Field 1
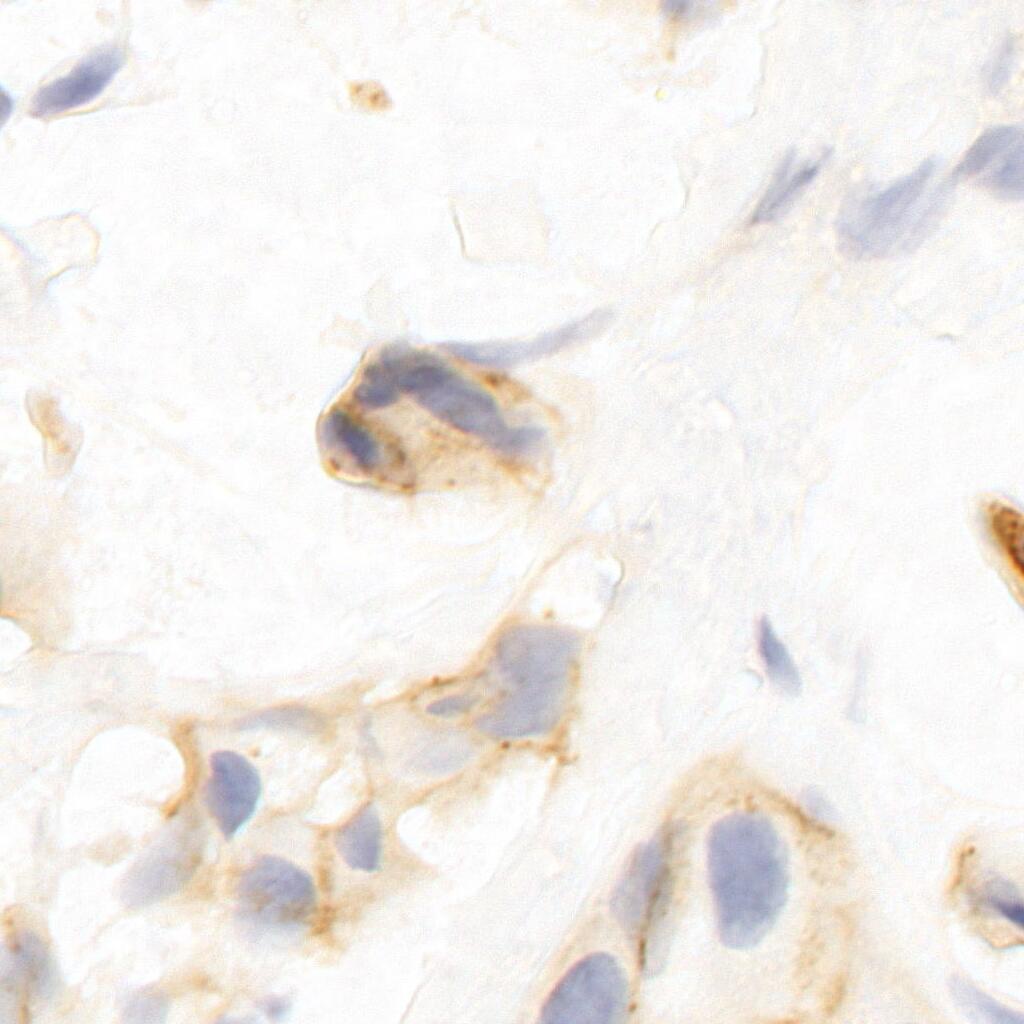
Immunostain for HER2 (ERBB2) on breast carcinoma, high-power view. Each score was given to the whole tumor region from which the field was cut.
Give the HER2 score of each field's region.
IHC score of the tumor region: 1+ (negative).
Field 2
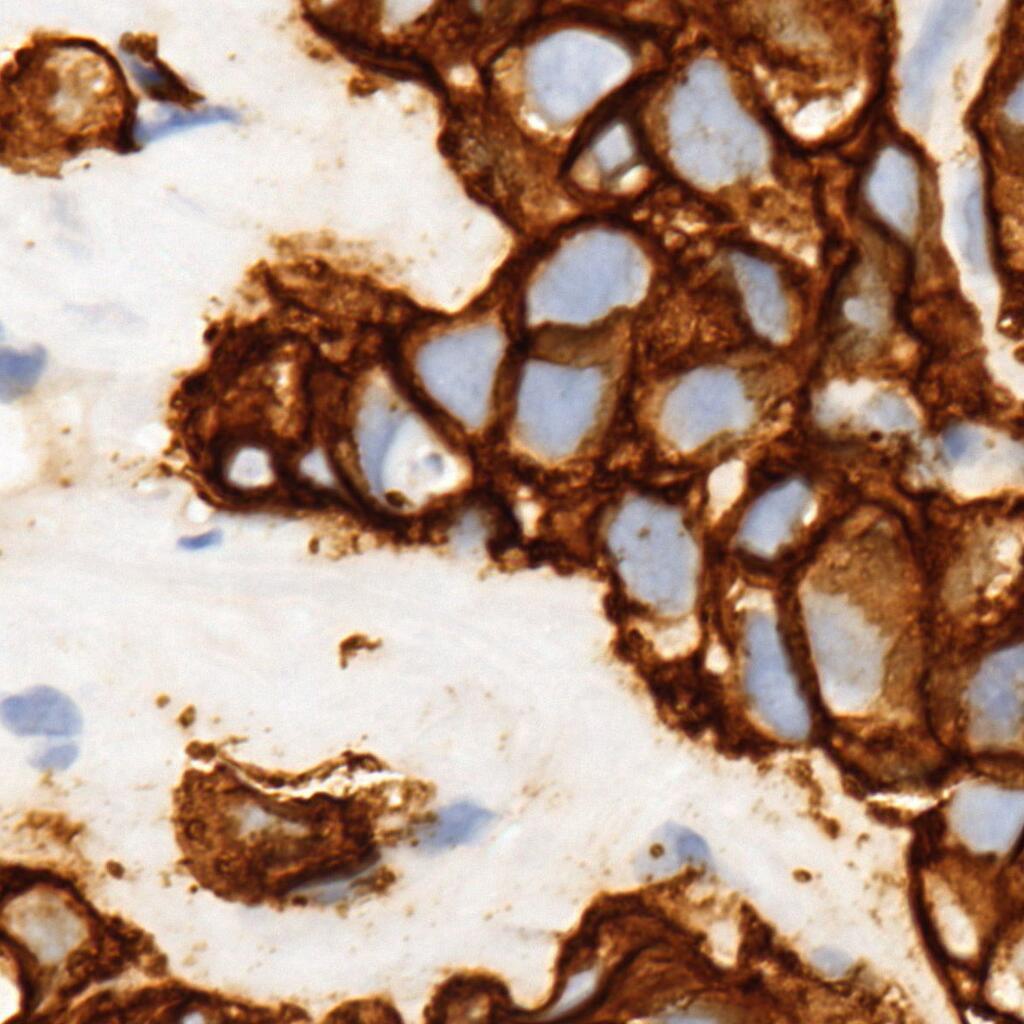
HER2 score of the region: 3+, positive.